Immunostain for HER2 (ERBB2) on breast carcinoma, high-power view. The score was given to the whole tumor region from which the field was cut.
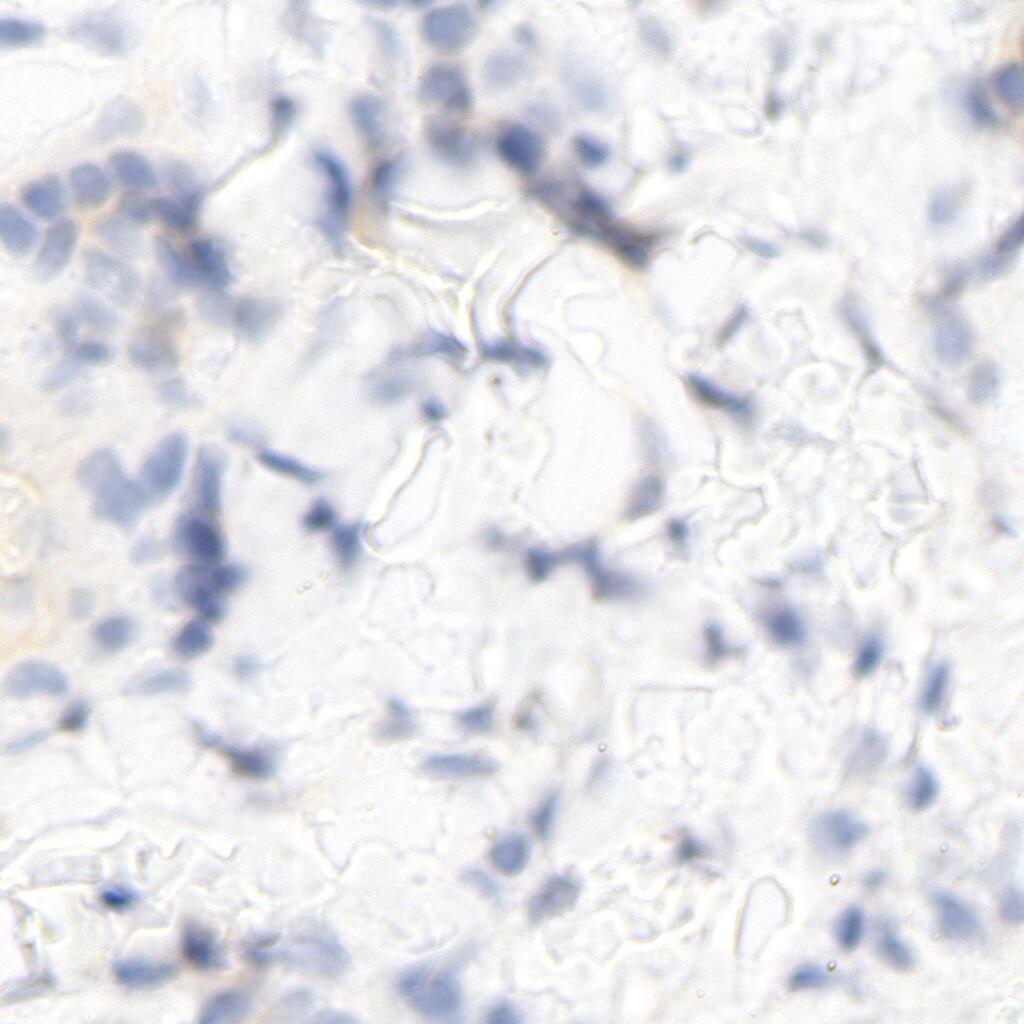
Region's HER2 IHC score: 0 (negative).